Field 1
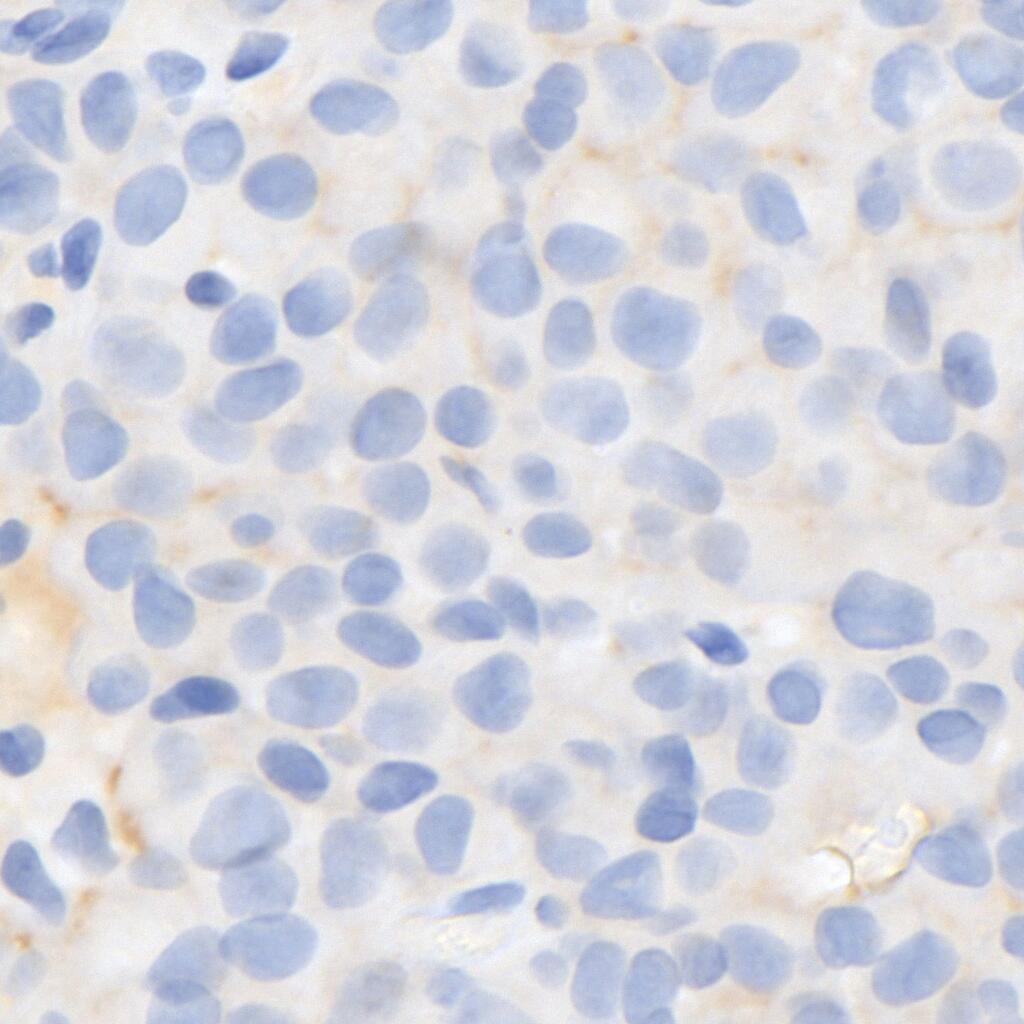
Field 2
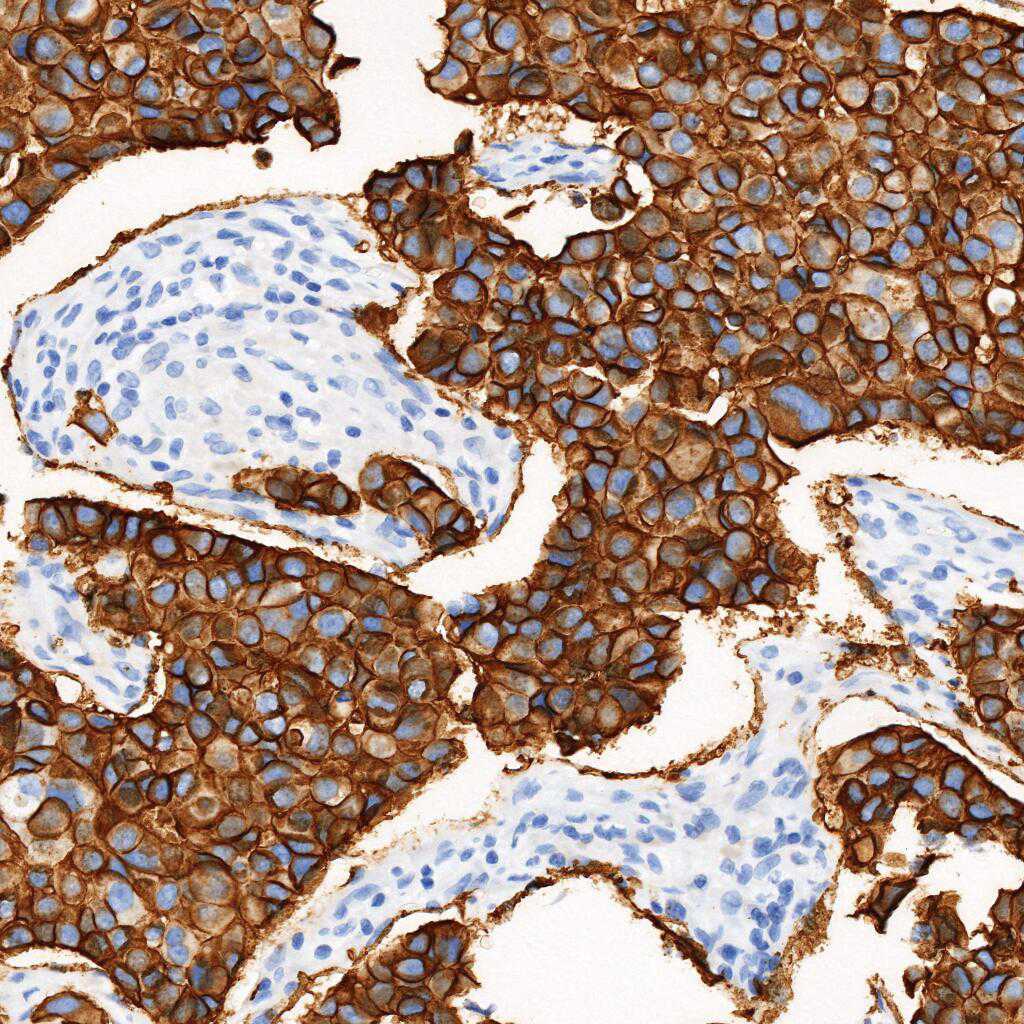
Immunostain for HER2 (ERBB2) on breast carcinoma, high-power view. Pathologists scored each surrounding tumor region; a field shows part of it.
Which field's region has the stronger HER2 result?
The region of Field 2 (3+) scores higher than the region of Field 1 (0).
Field 1: negative.
Field 2: positive.